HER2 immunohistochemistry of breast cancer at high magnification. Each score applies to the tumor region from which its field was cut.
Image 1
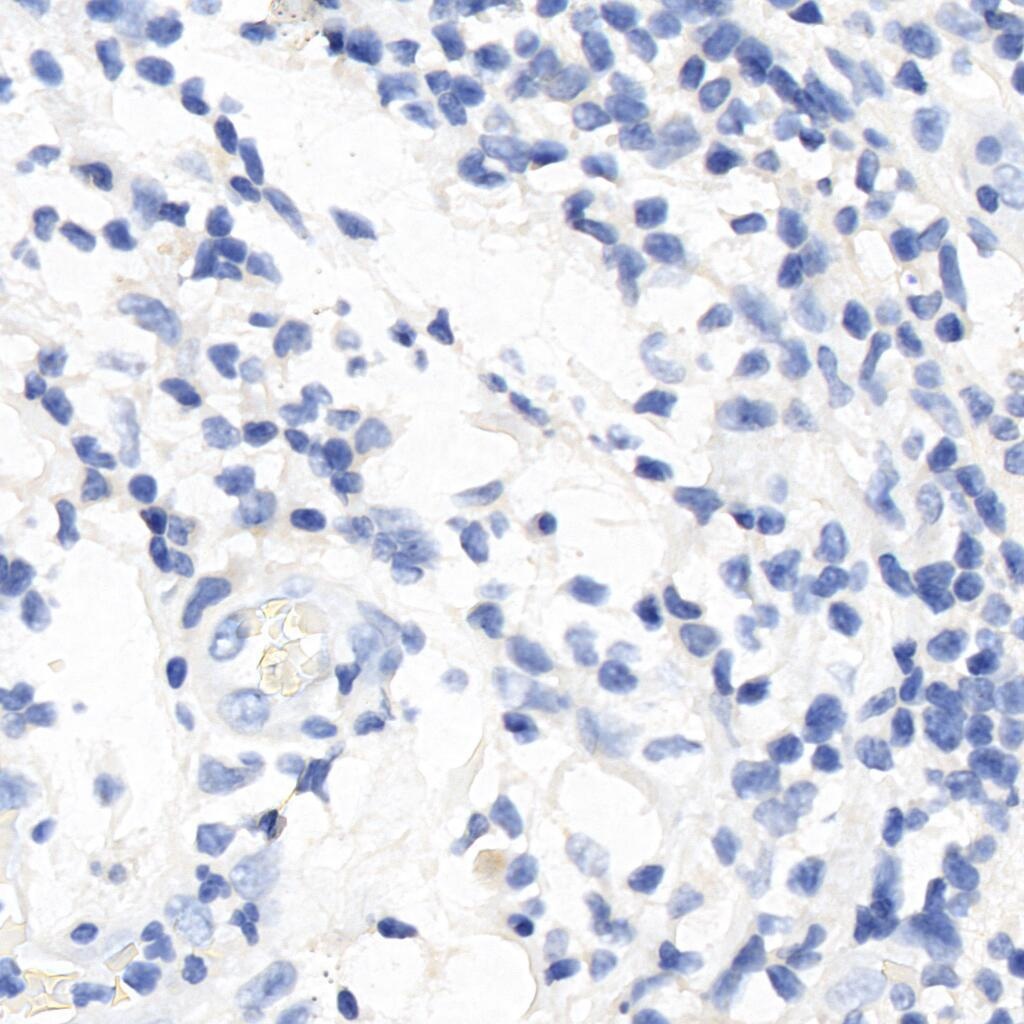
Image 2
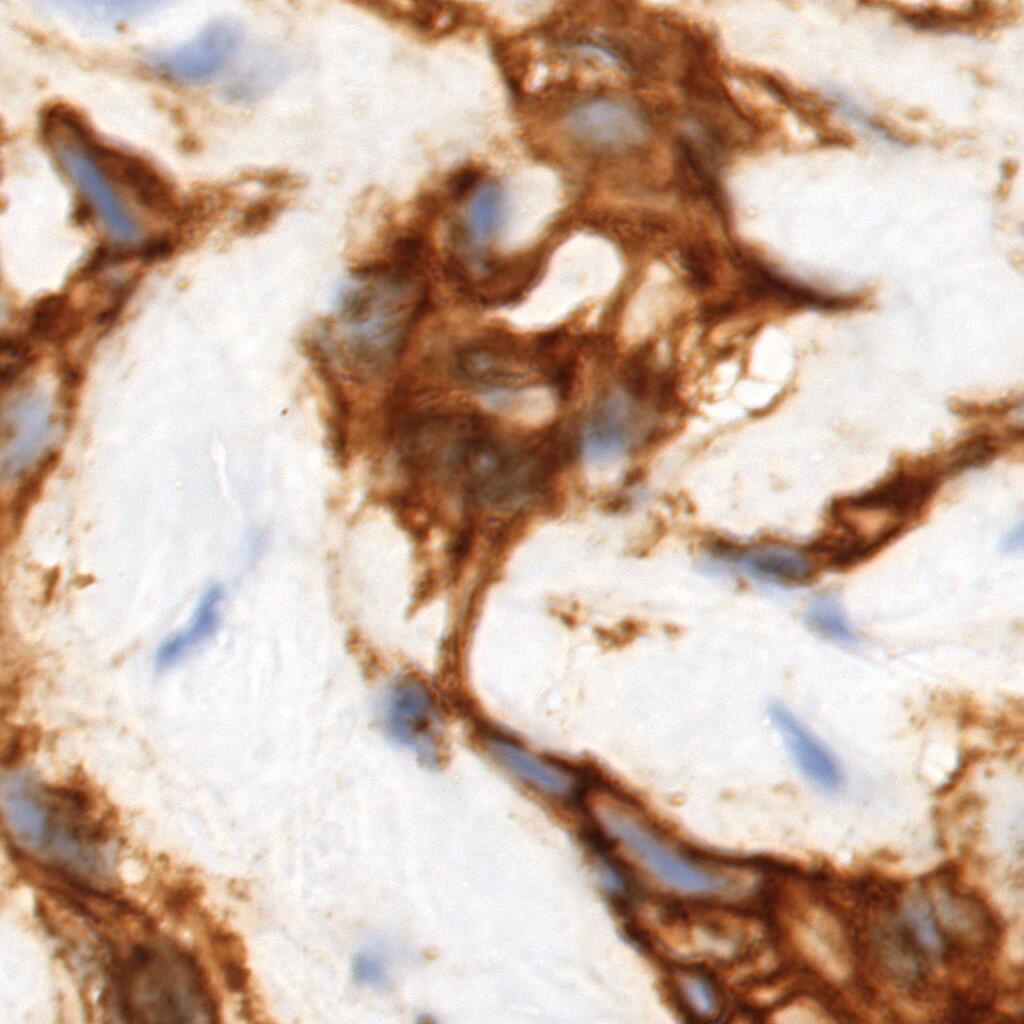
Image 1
HER2 score of the region: 0, negative. One field does not decide a patient's score, which is read over all tumor cells in the specimen.
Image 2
The region scores 3+, a score defined as strong, complete circumferential membrane staining in more than 10% of tumor cells. The result is positive.